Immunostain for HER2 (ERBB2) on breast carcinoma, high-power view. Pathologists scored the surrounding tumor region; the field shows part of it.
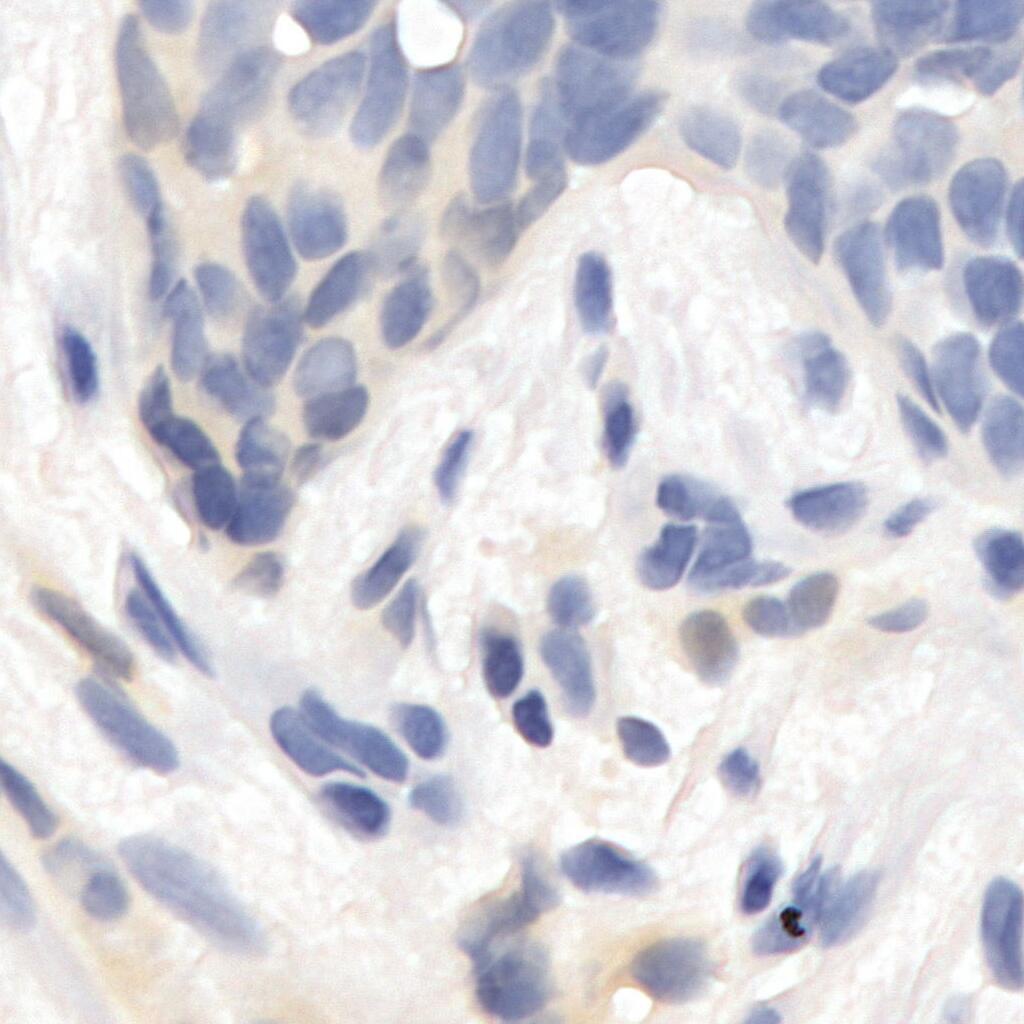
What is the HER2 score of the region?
The region scores 0, which is negative. A patient's HER2 score is read over the whole tumor, not one field.